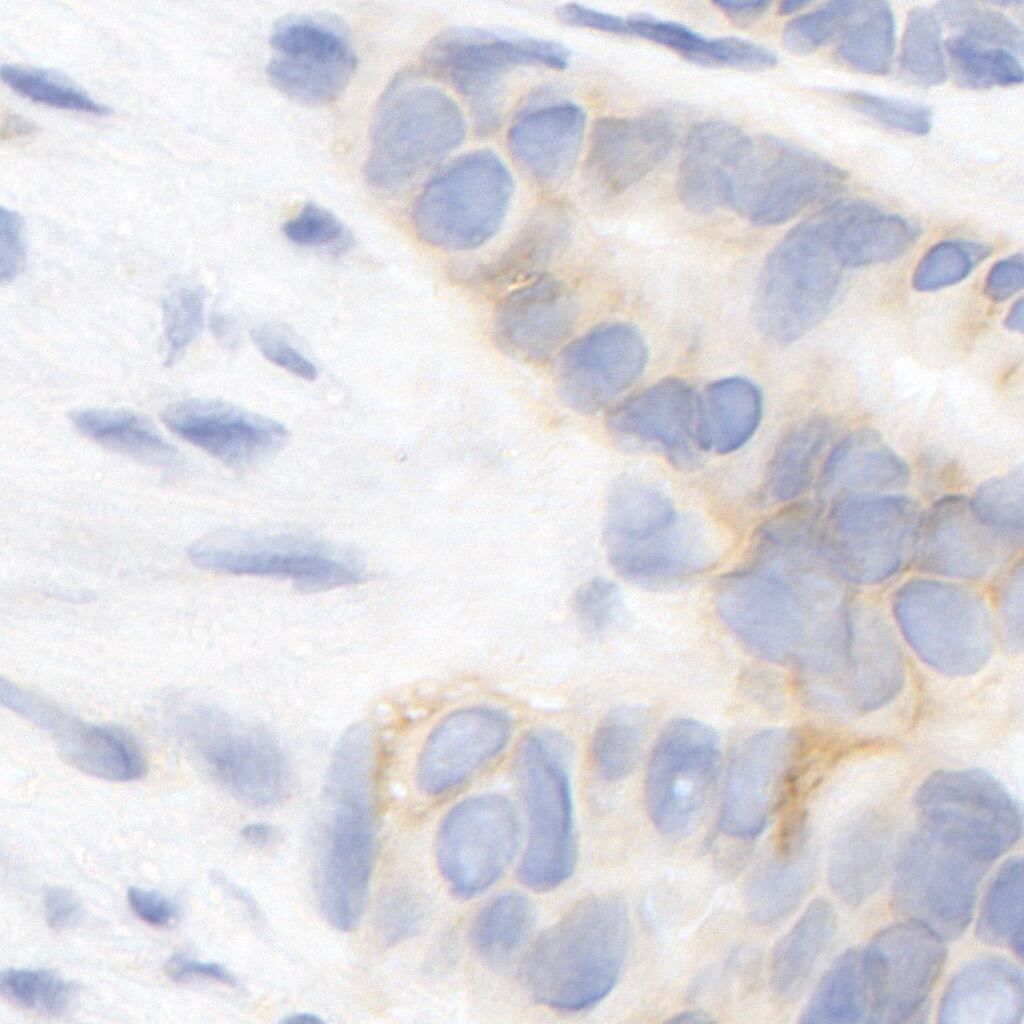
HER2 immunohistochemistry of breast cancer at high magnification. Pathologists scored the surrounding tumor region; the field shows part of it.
Region's HER2 IHC score: 1+ (negative).